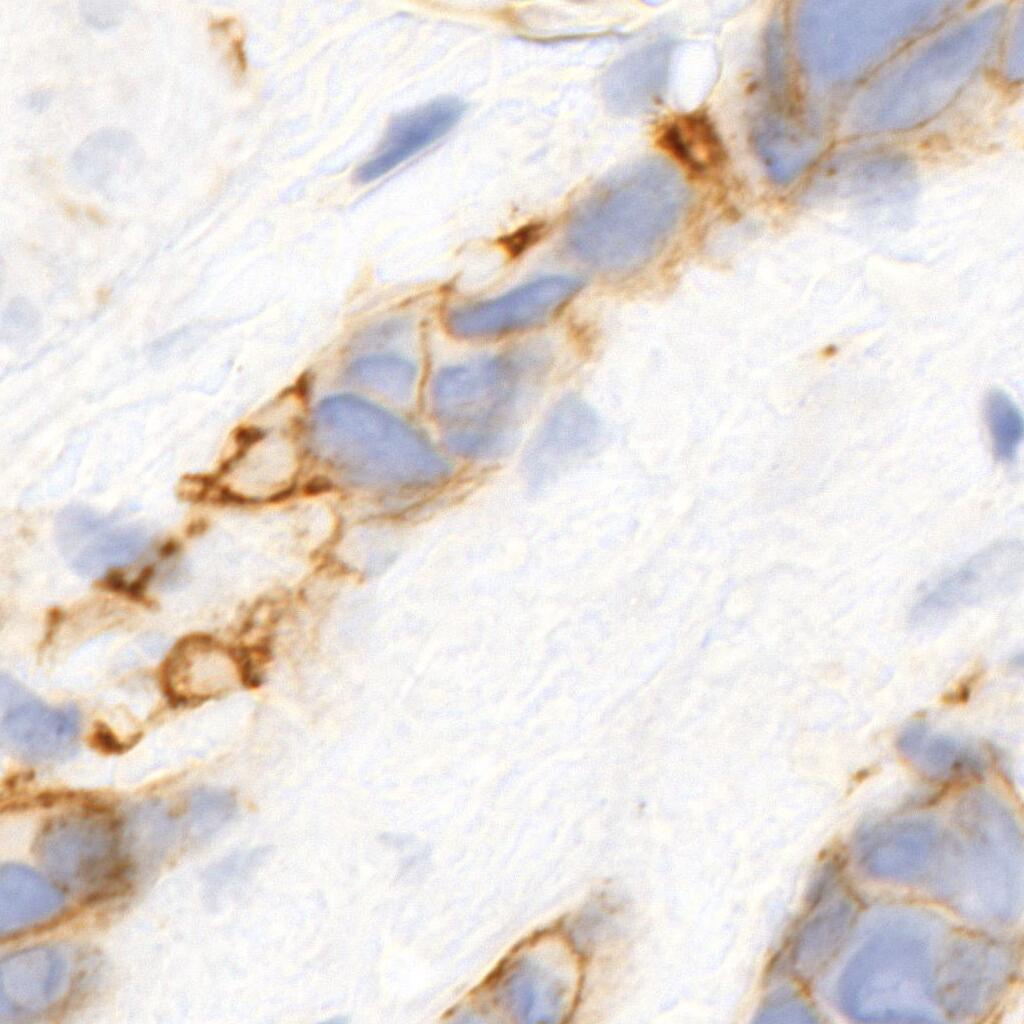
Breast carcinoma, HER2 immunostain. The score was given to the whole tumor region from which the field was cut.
IHC score of the tumor region: 1+, negative. A patient's HER2 score is read over the whole tumor, not one field.